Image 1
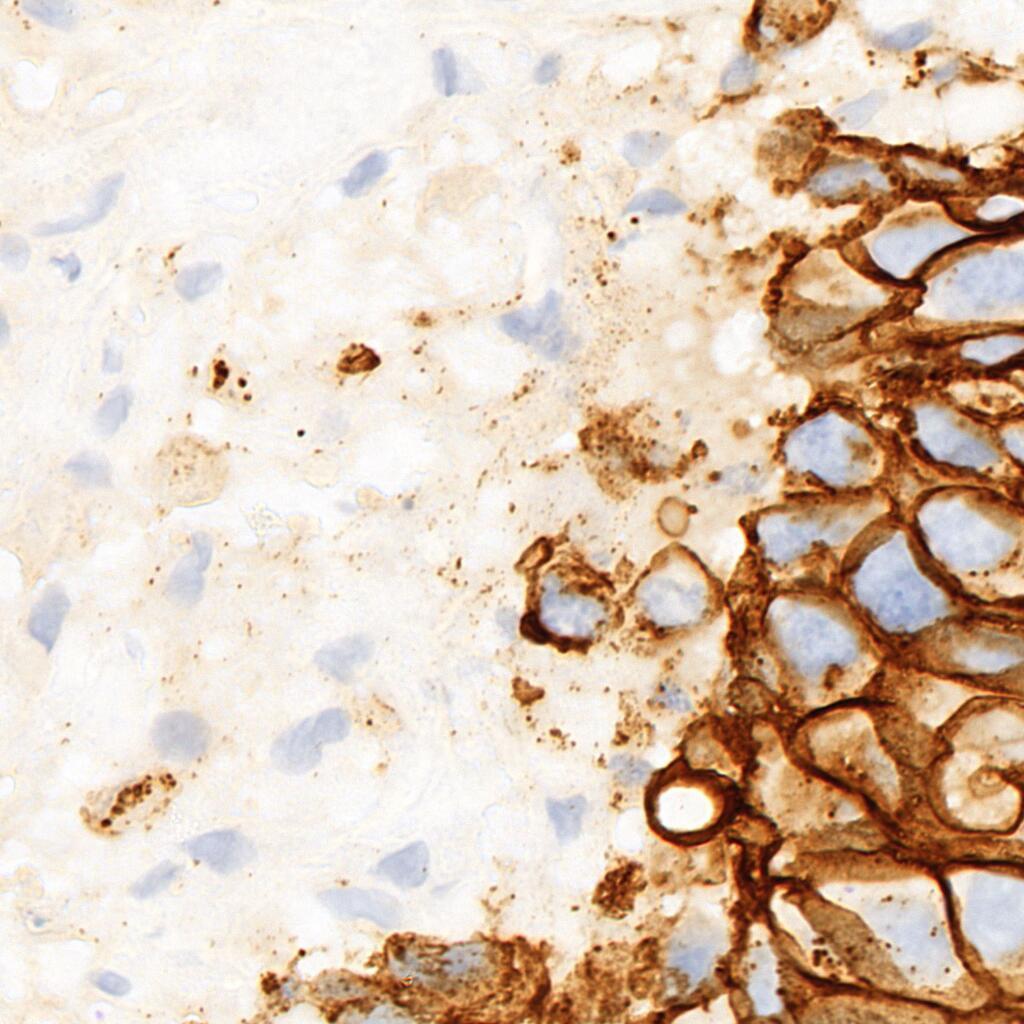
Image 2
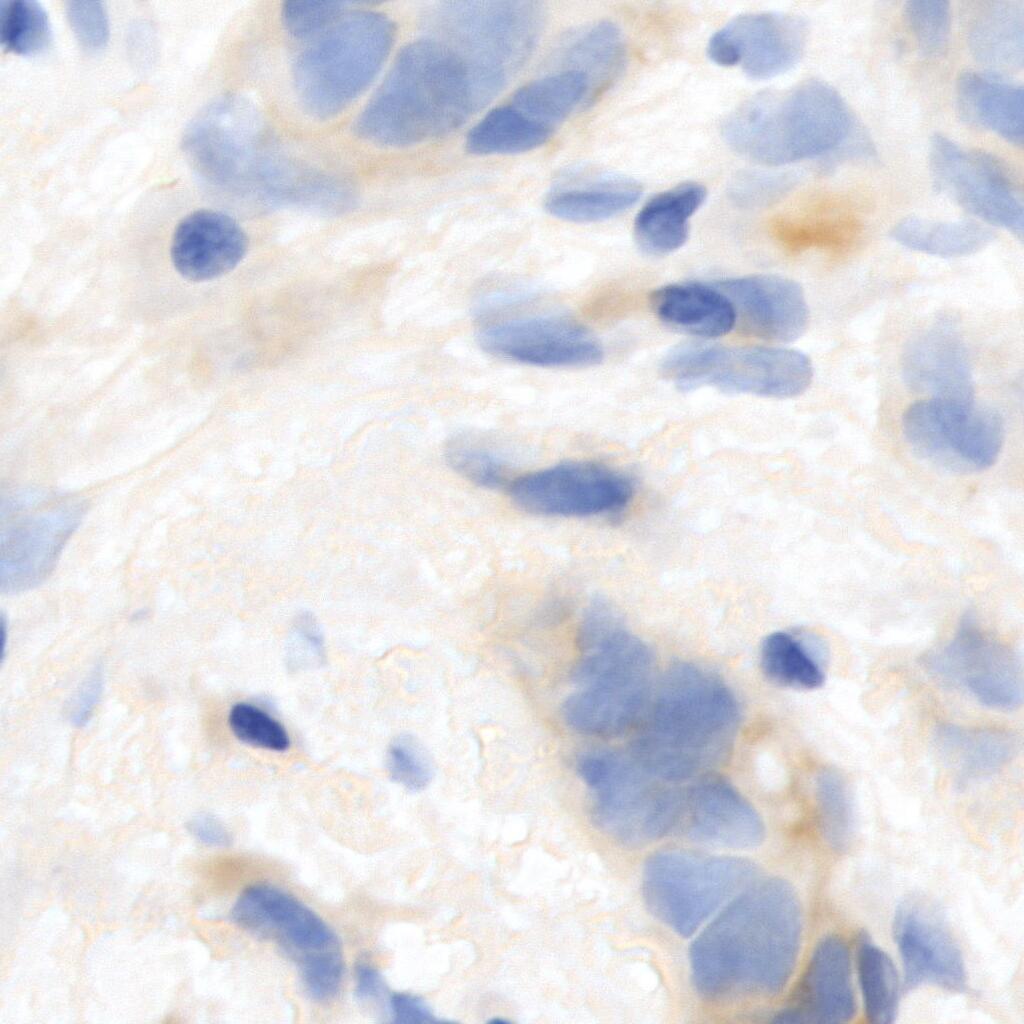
Breast cancer tissue stained for HER2.
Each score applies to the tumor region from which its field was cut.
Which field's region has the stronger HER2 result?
The region of Image 1 (3+) scores higher than the region of Image 2 (1+).
Image 1: positive.
Image 2: negative.